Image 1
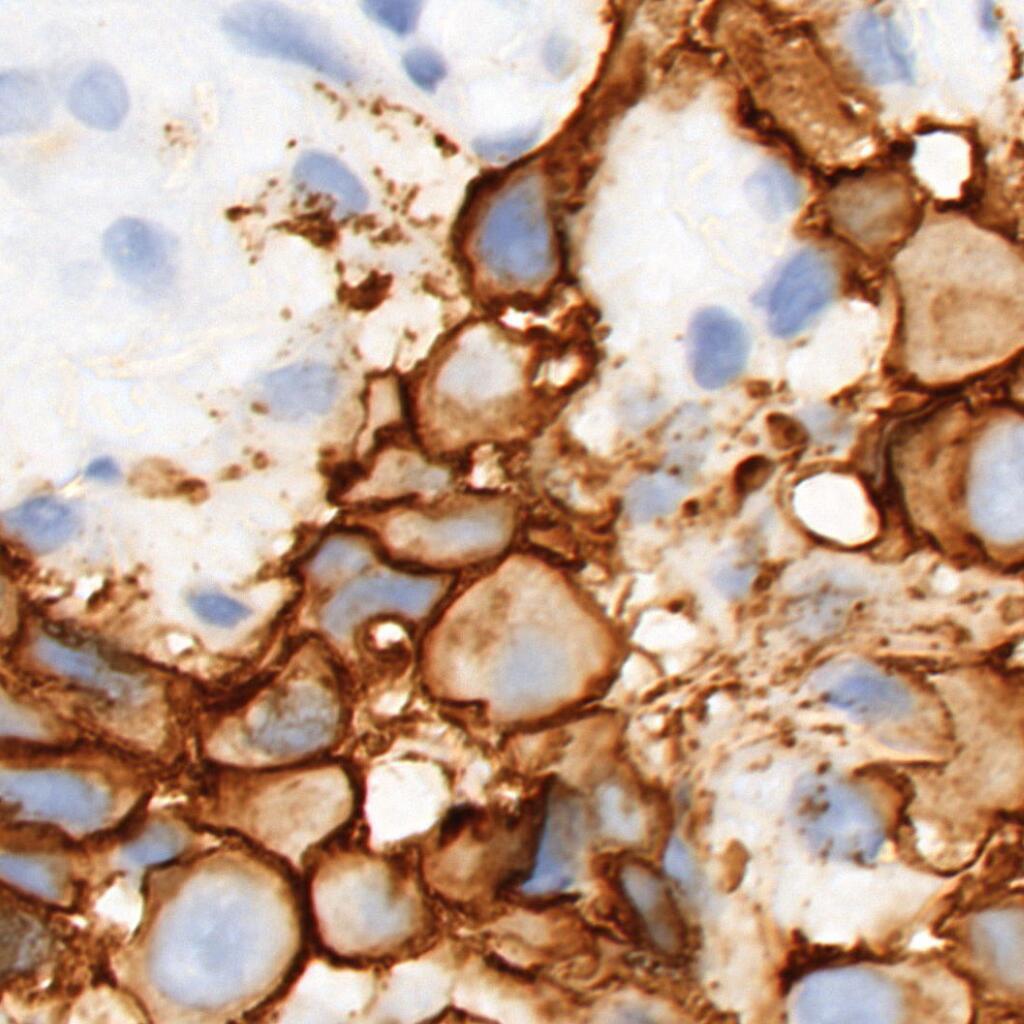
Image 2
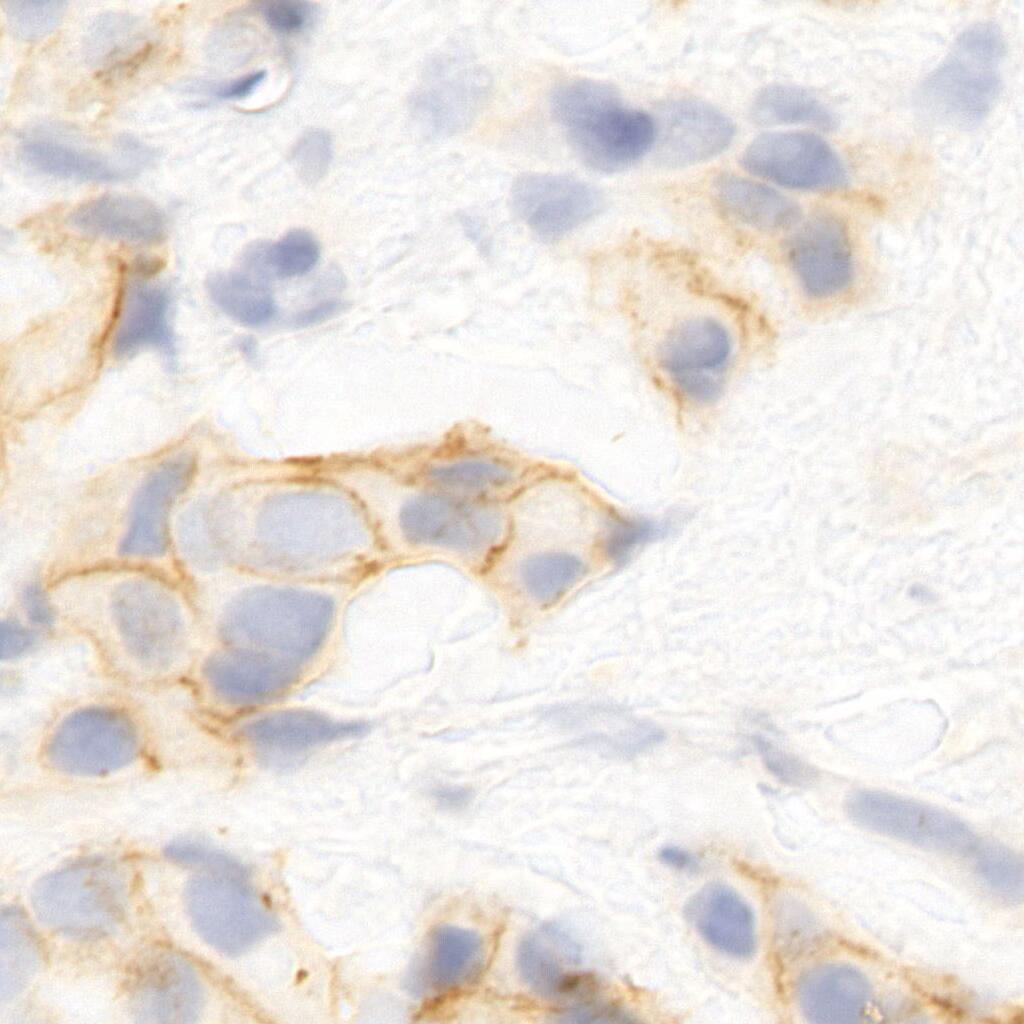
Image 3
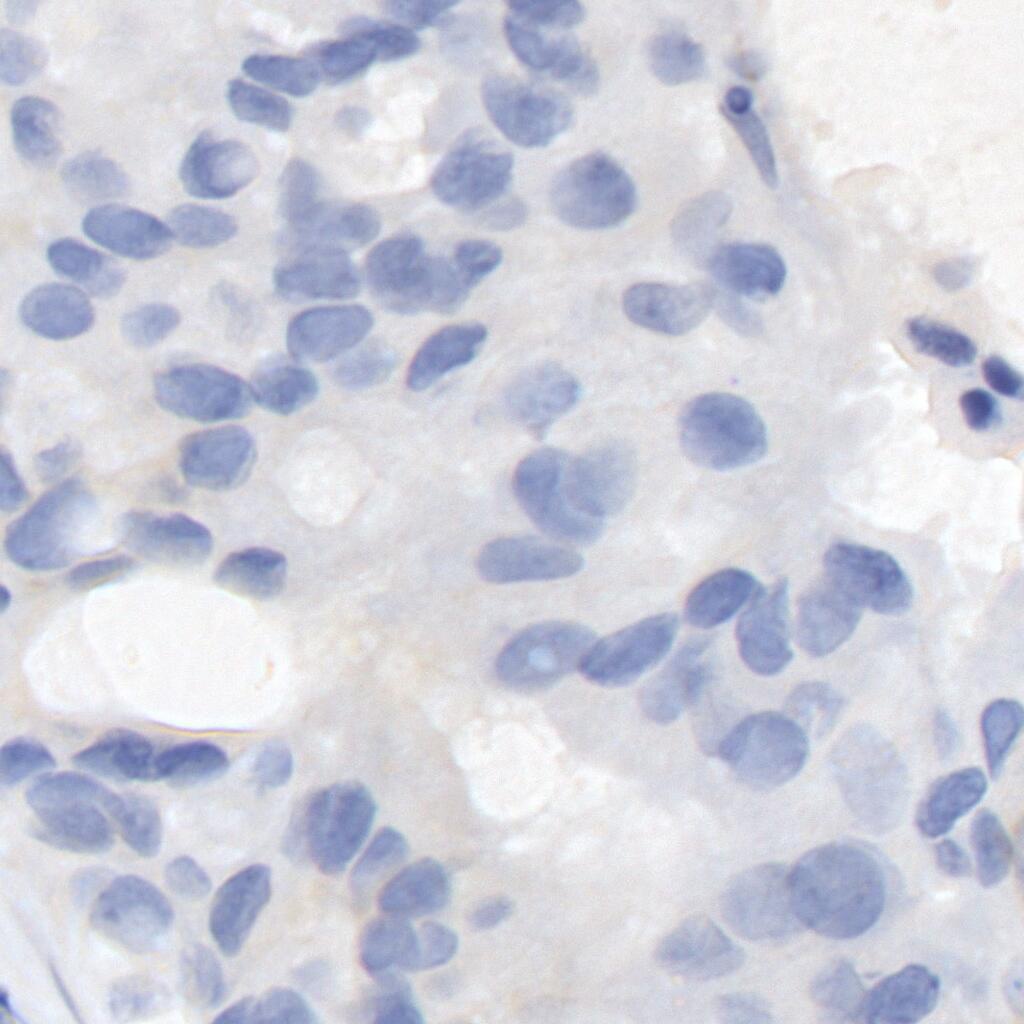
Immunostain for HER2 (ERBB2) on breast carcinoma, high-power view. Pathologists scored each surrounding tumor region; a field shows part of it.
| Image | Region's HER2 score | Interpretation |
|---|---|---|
| 1 | 3+ | positive |
| 2 | 1+ | negative |
| 3 | 0 | negative |